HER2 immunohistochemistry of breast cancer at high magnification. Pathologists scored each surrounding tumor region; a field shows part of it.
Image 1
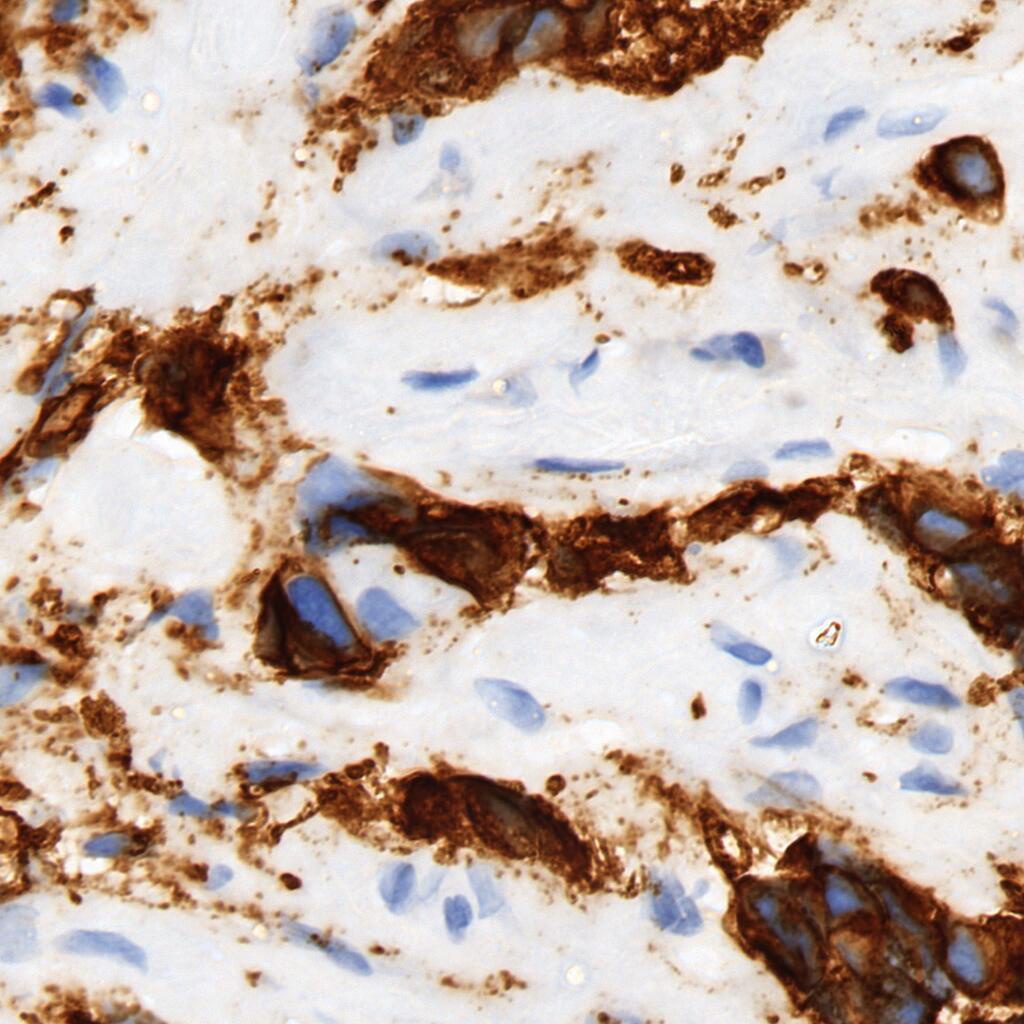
{"region_her2_score": "3+", "interpretation": "positive"}
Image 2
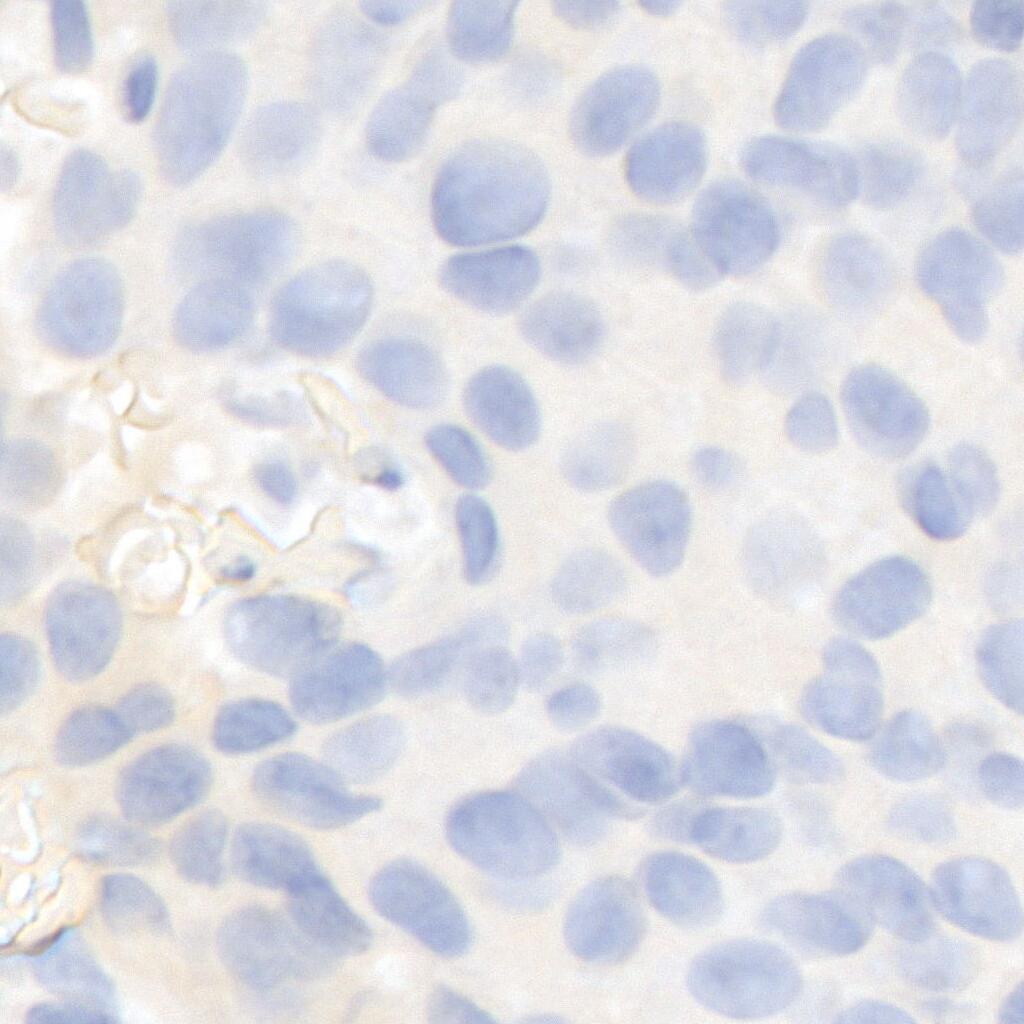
{"region_her2_score": "0", "interpretation": "negative"}